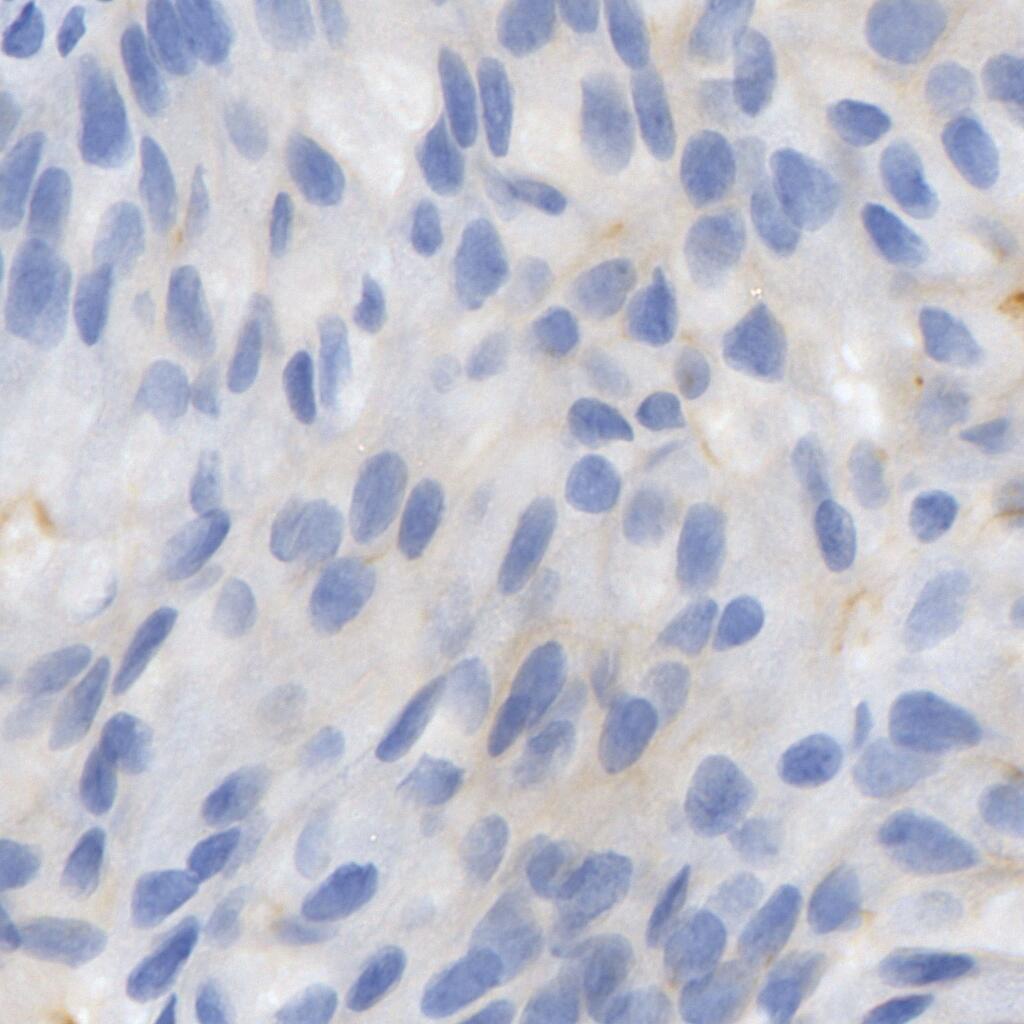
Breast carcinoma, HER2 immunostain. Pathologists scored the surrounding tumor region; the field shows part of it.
HER2 score of the region: 0 (negative).